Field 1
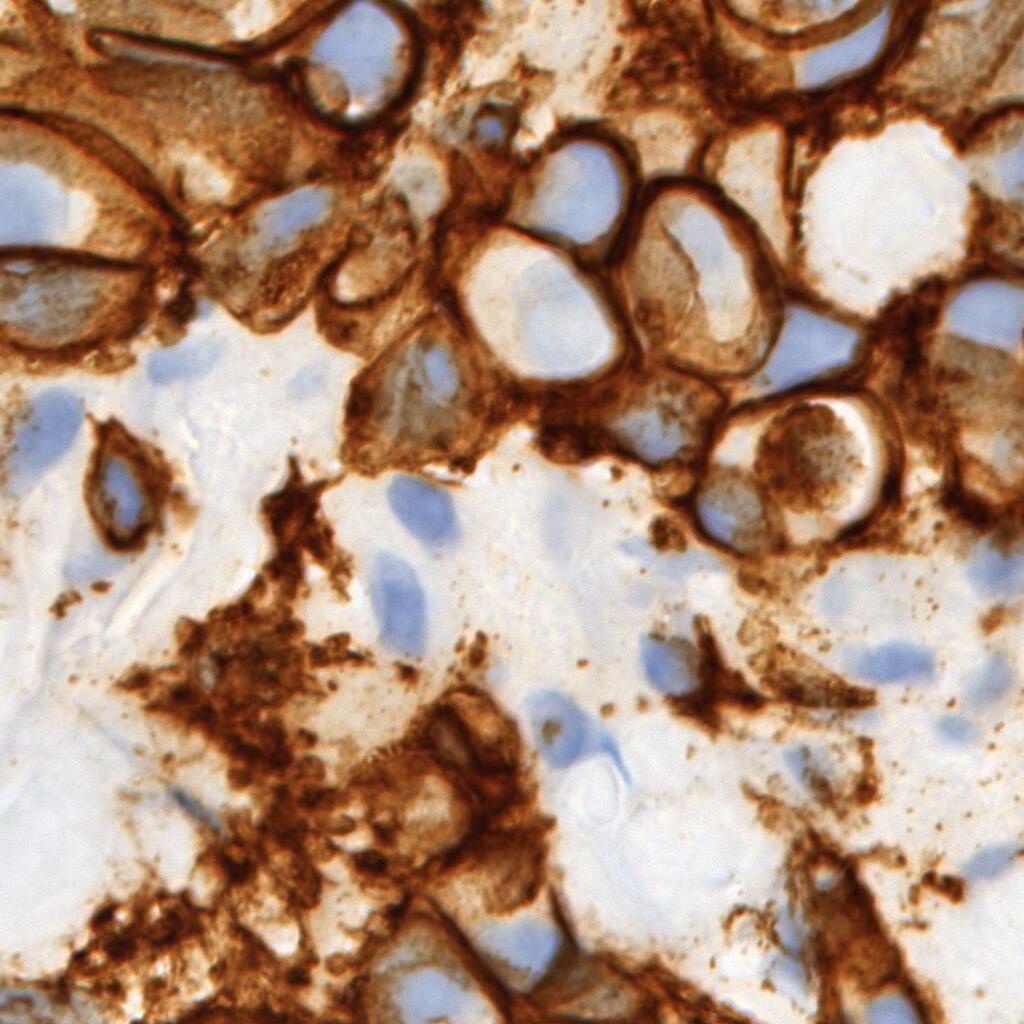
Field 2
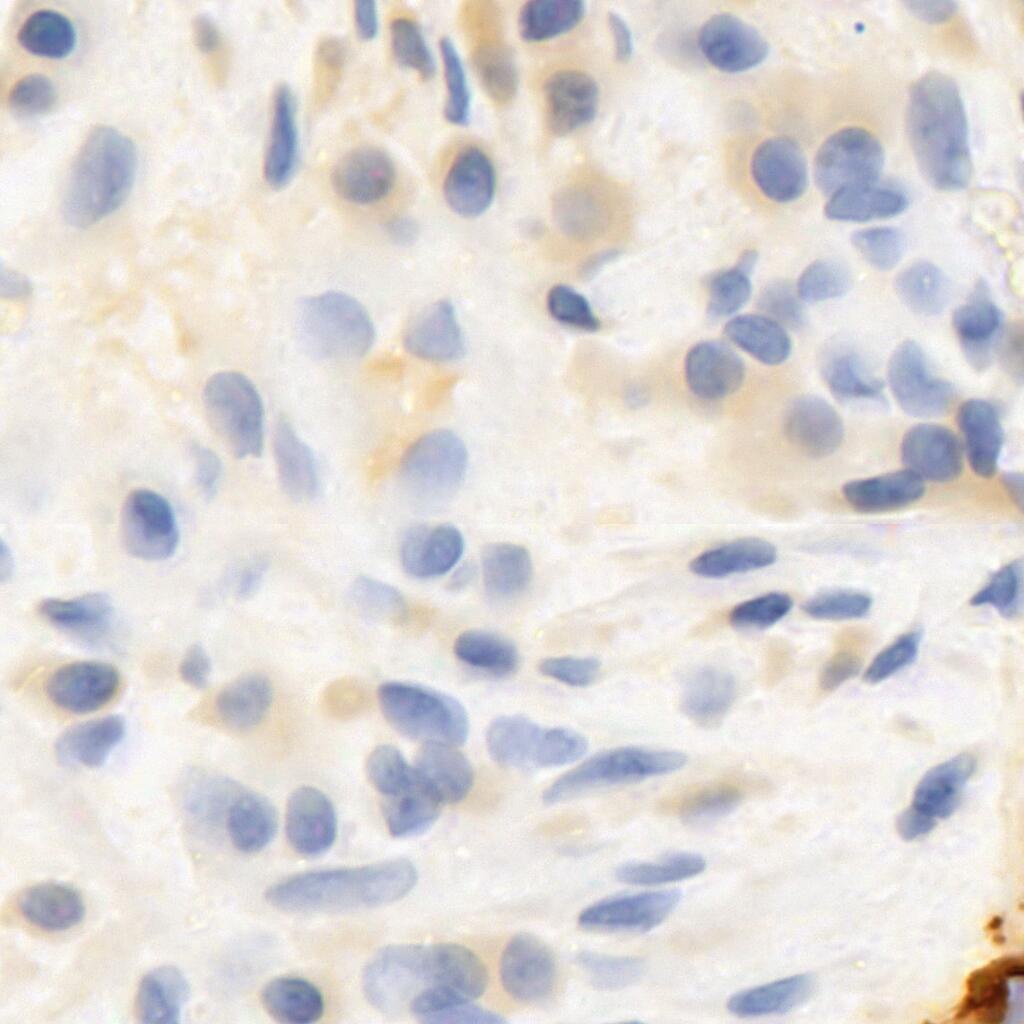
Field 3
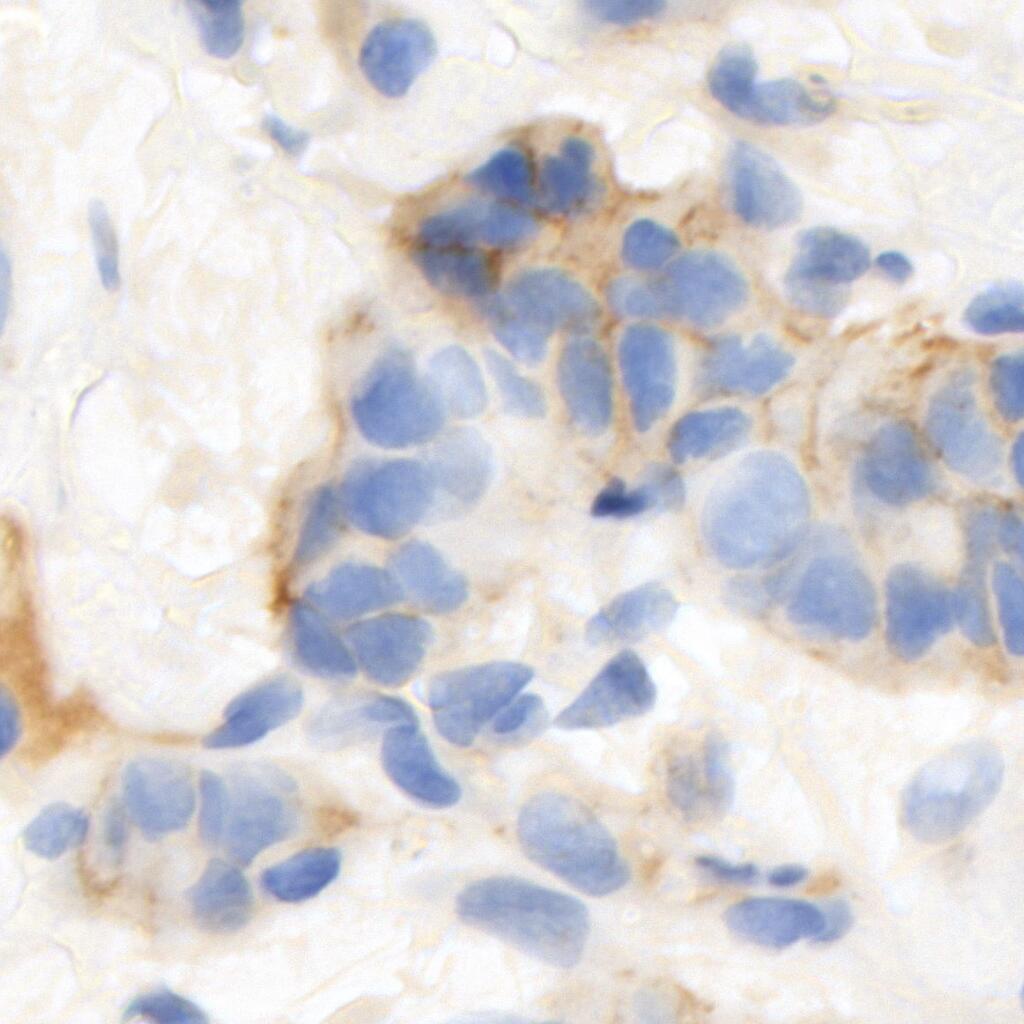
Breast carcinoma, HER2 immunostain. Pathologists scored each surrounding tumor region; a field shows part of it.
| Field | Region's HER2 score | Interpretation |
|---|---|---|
| 1 | 3+ | positive |
| 2 | 1+ | negative |
| 3 | 1+ | negative |